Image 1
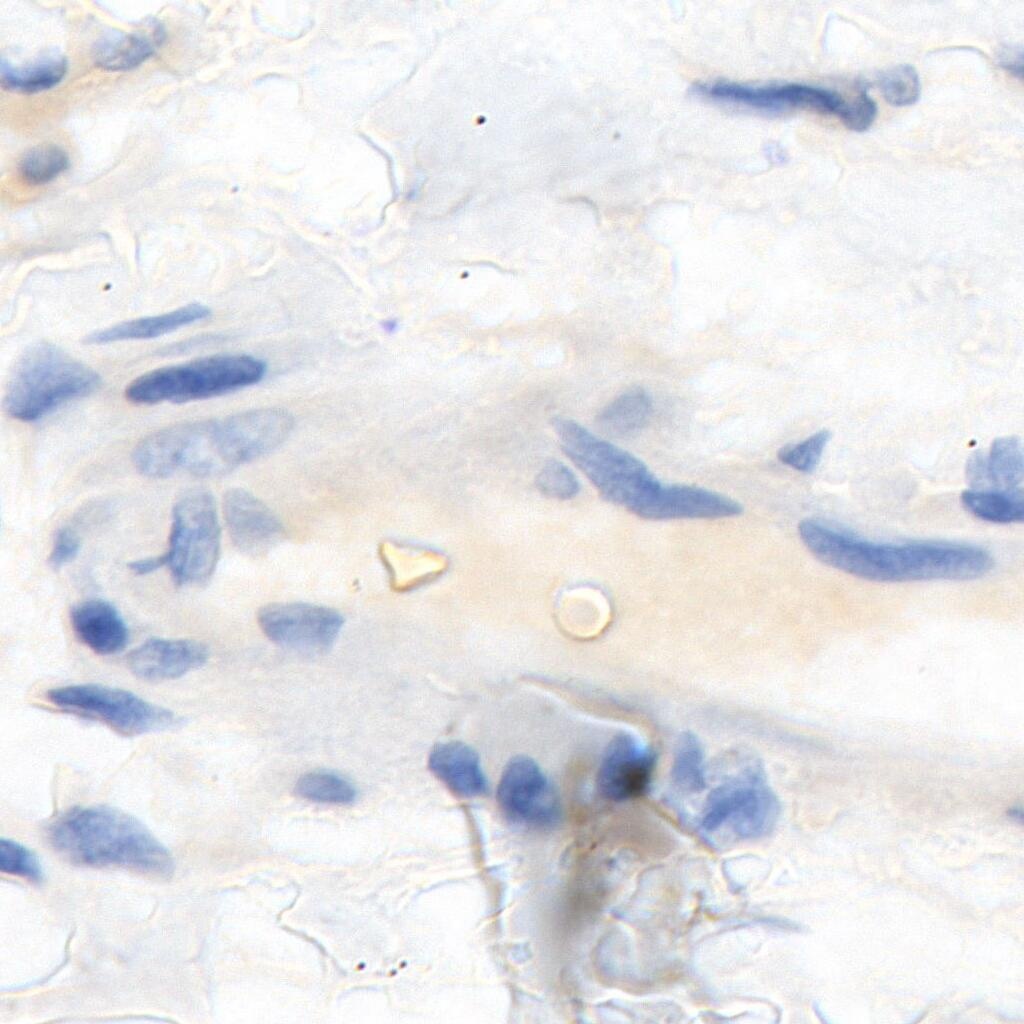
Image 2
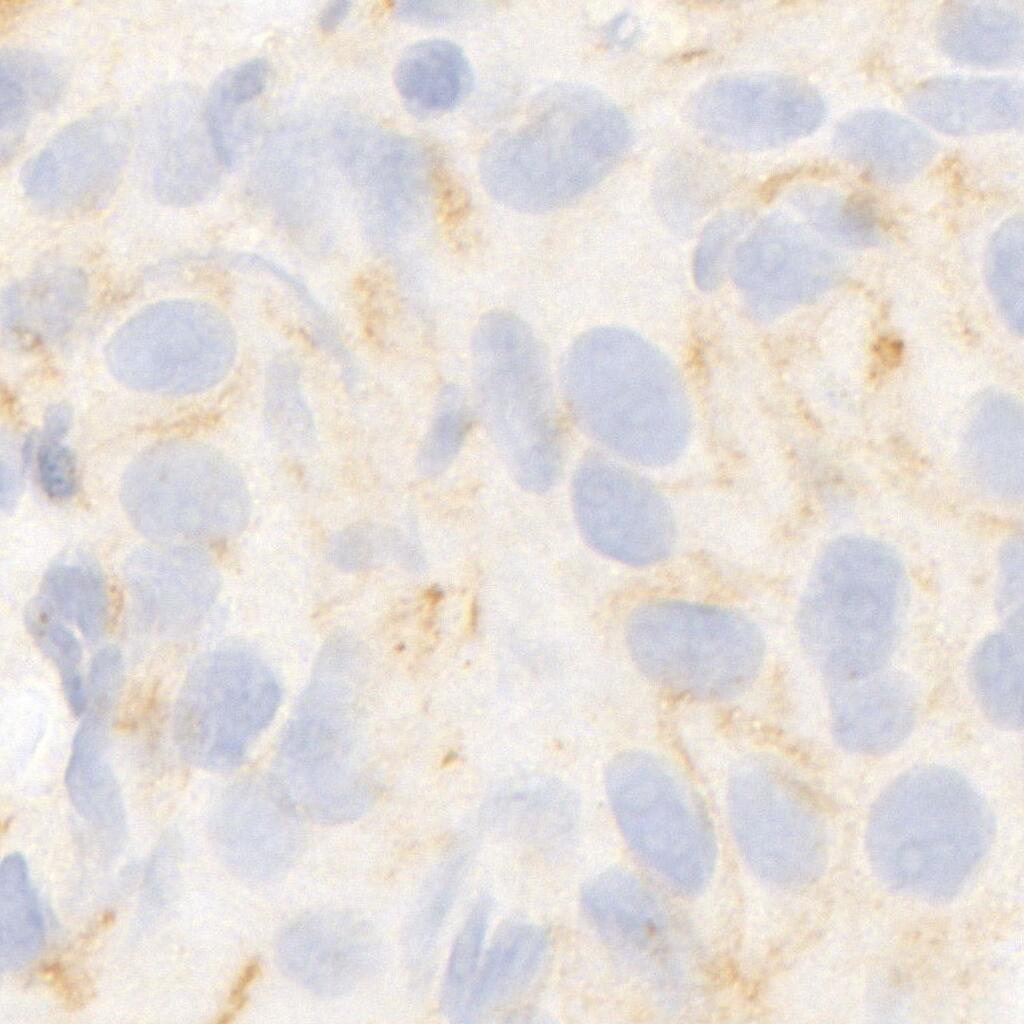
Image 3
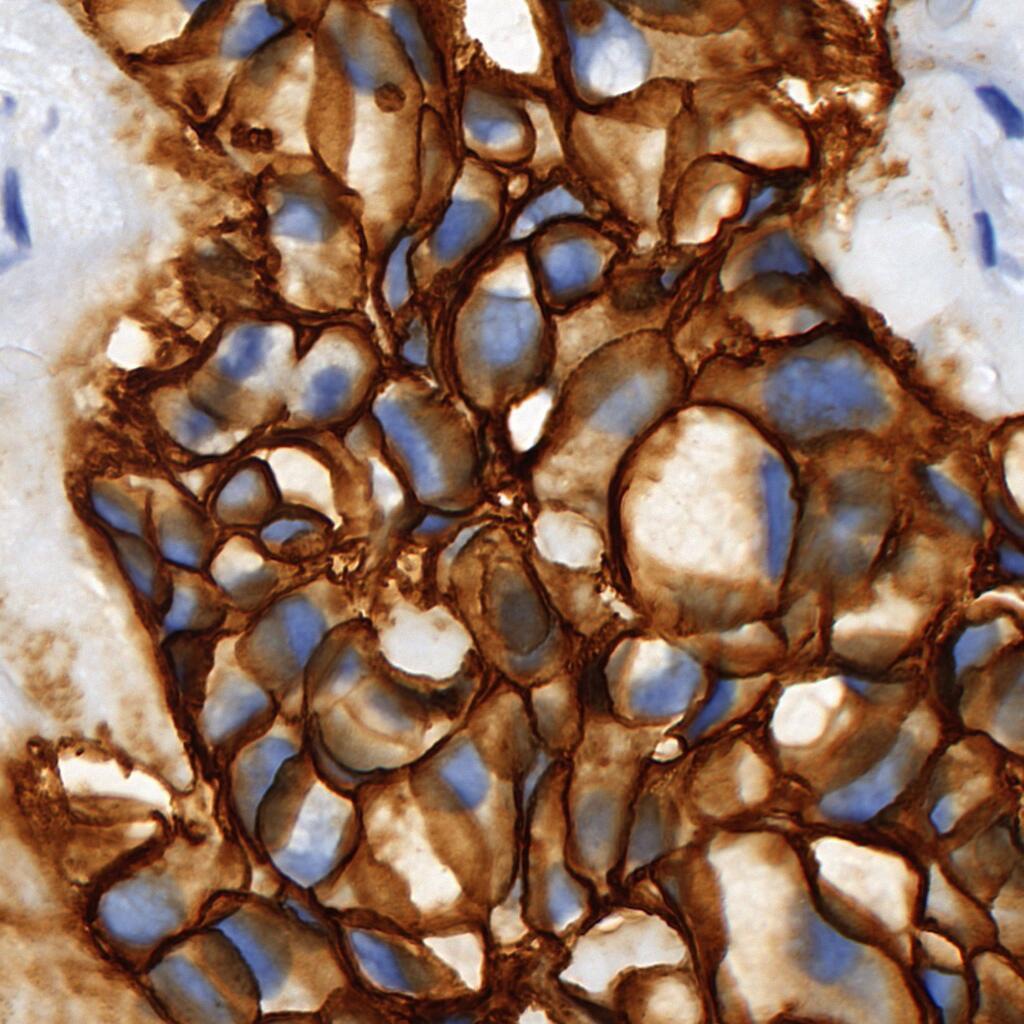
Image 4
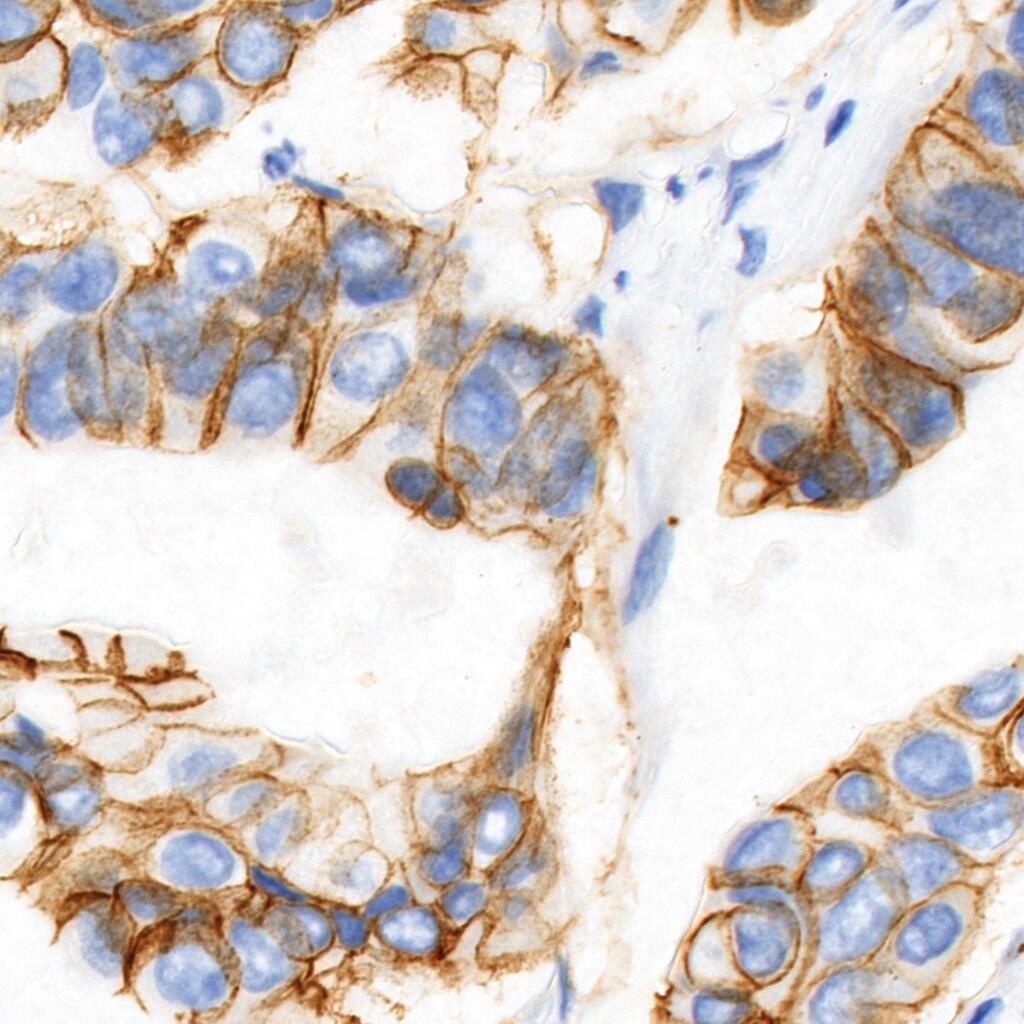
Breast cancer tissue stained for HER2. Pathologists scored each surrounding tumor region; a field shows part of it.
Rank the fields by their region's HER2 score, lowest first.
Image 1 (0), Image 2 (1+), Image 4 (2+), Image 3 (3+).
Image 1: negative.
Image 2: negative.
Image 3: positive.
Image 4: equivocal.